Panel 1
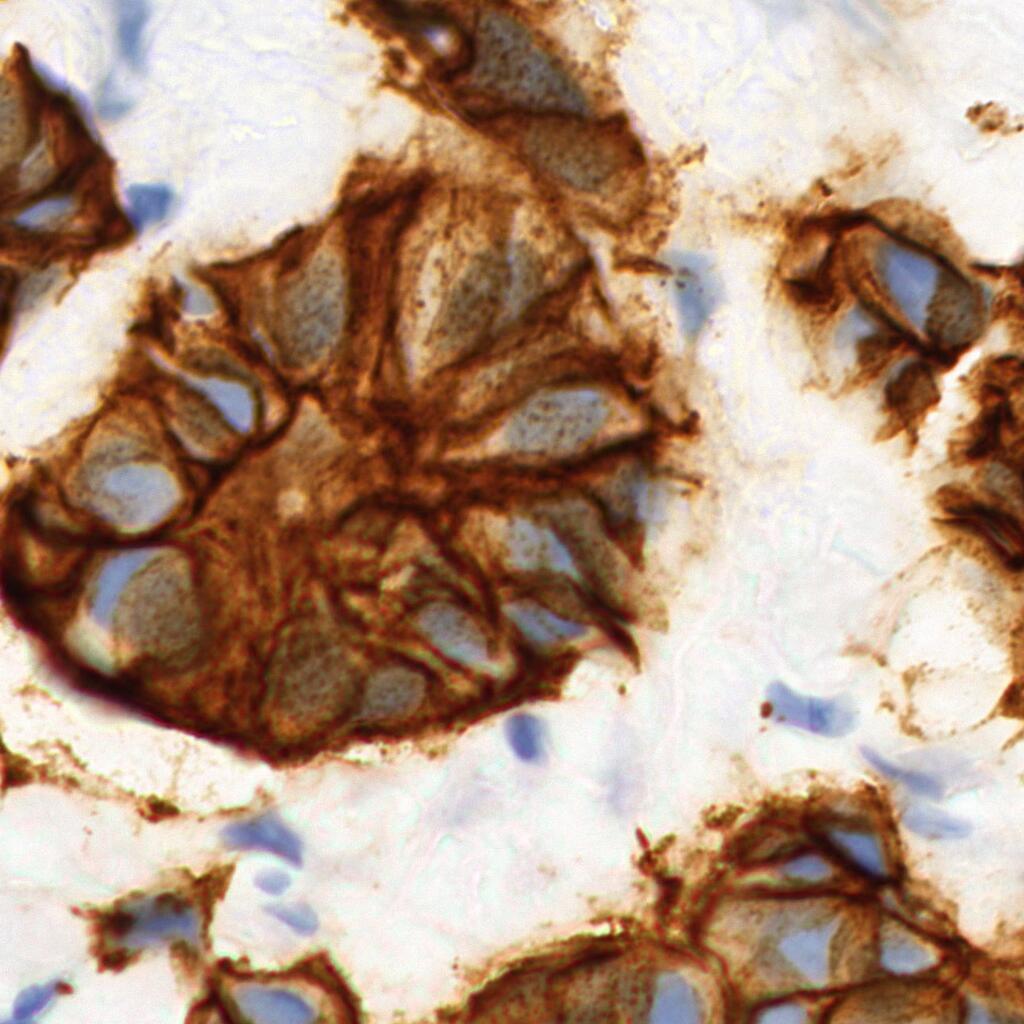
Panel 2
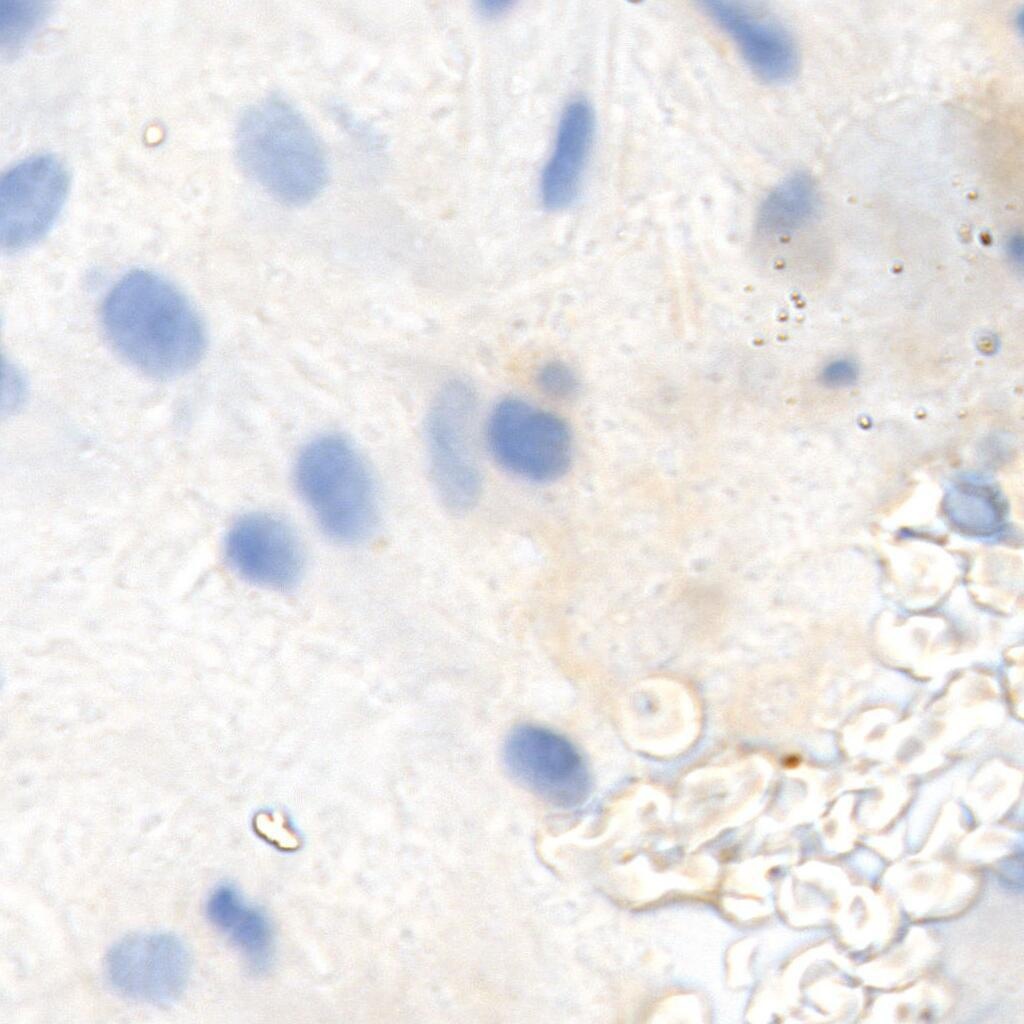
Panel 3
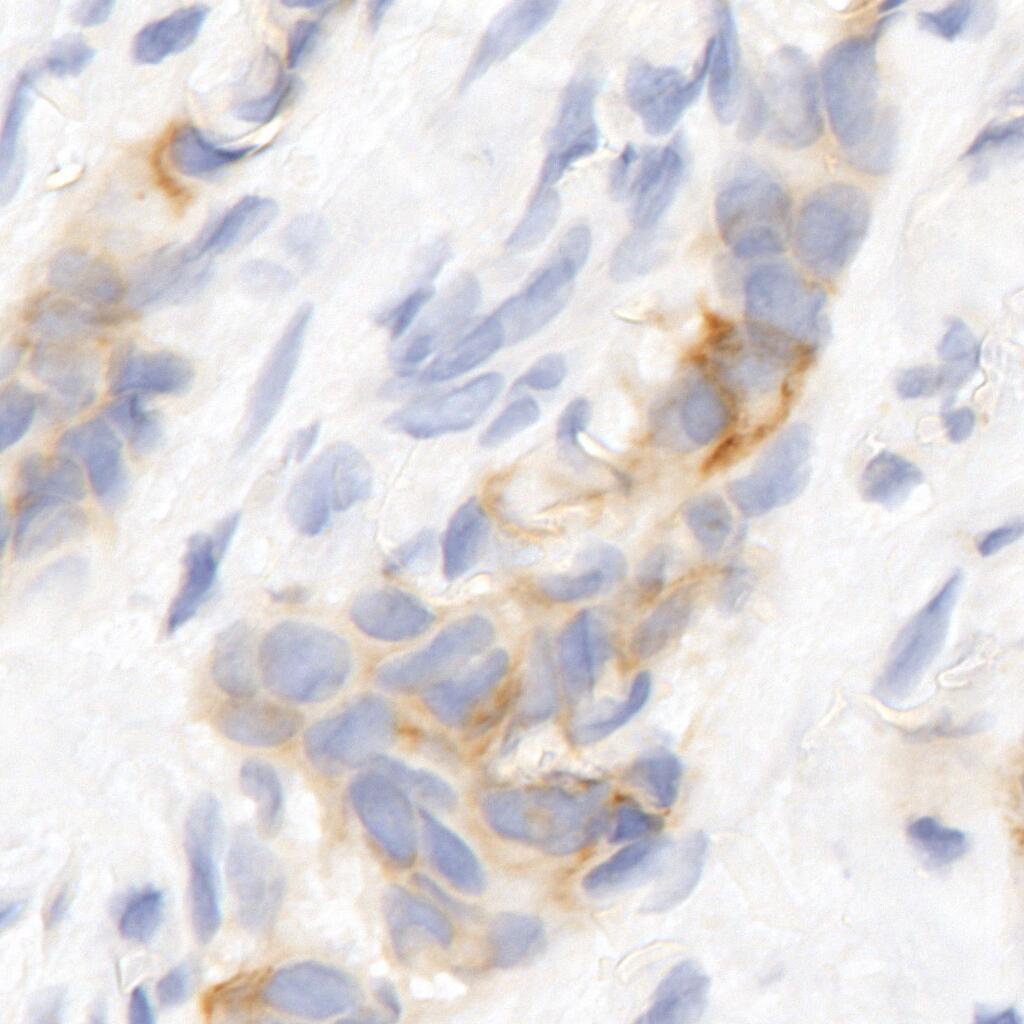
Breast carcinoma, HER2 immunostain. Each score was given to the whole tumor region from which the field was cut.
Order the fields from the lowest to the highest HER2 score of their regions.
Panel 2 (0), Panel 3 (1+), Panel 1 (3+).
Panel 1: positive.
Panel 2: negative.
Panel 3: negative.